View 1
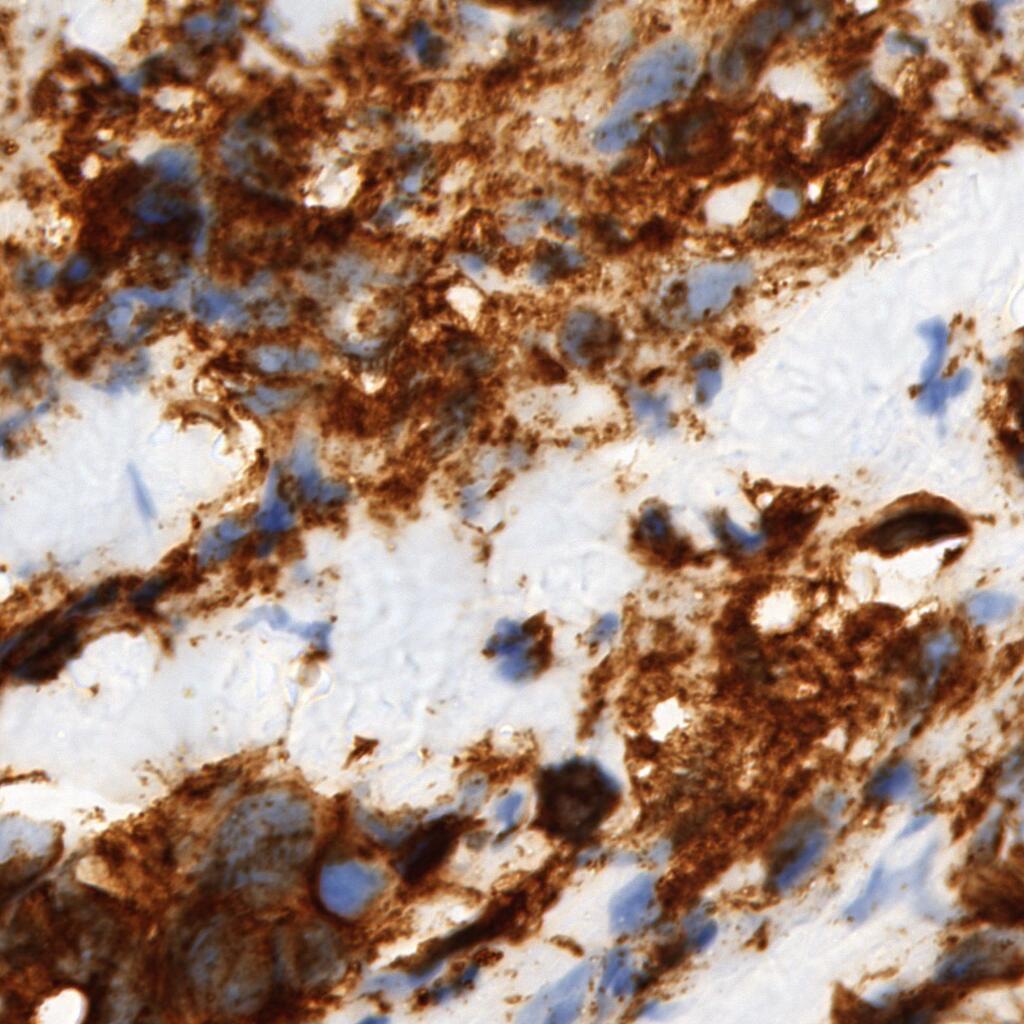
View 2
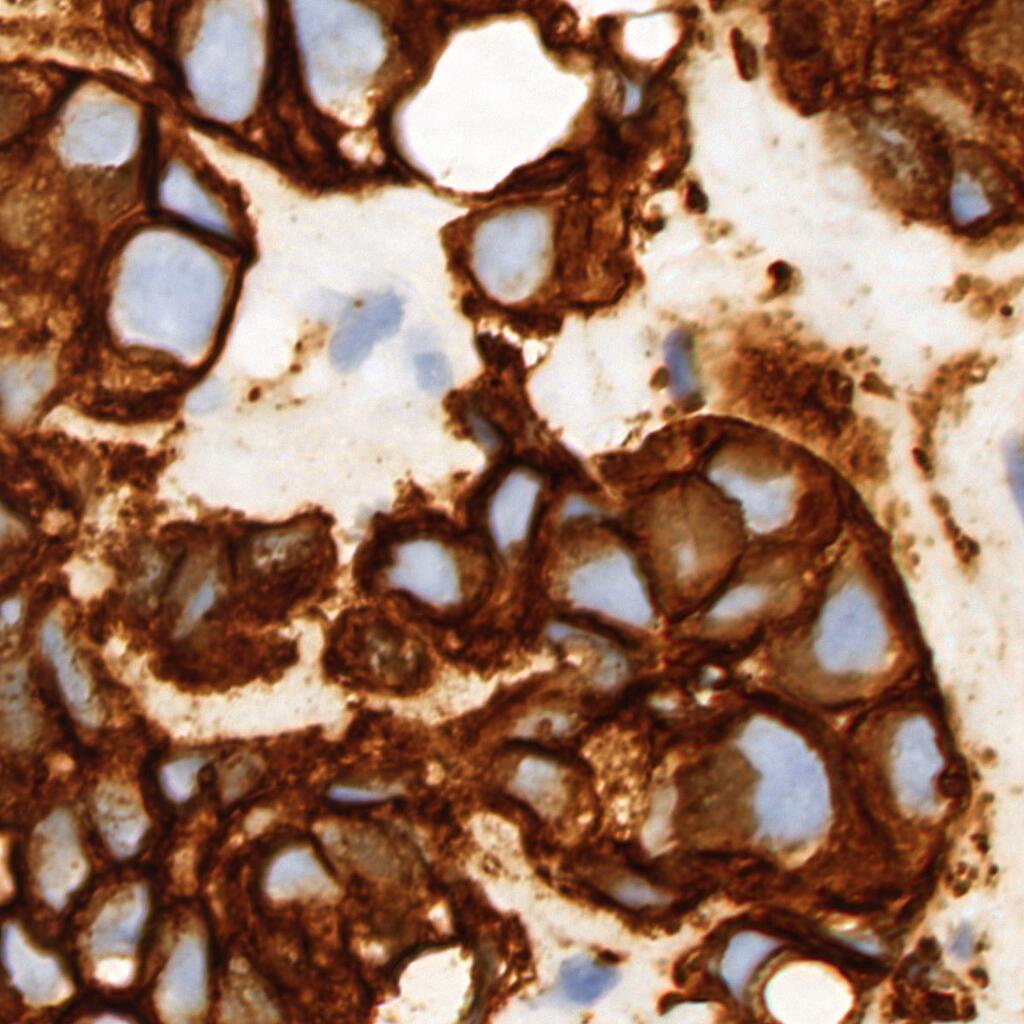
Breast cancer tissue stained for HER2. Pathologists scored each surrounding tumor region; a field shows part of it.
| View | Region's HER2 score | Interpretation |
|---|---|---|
| 1 | 3+ | positive |
| 2 | 3+ | positive |